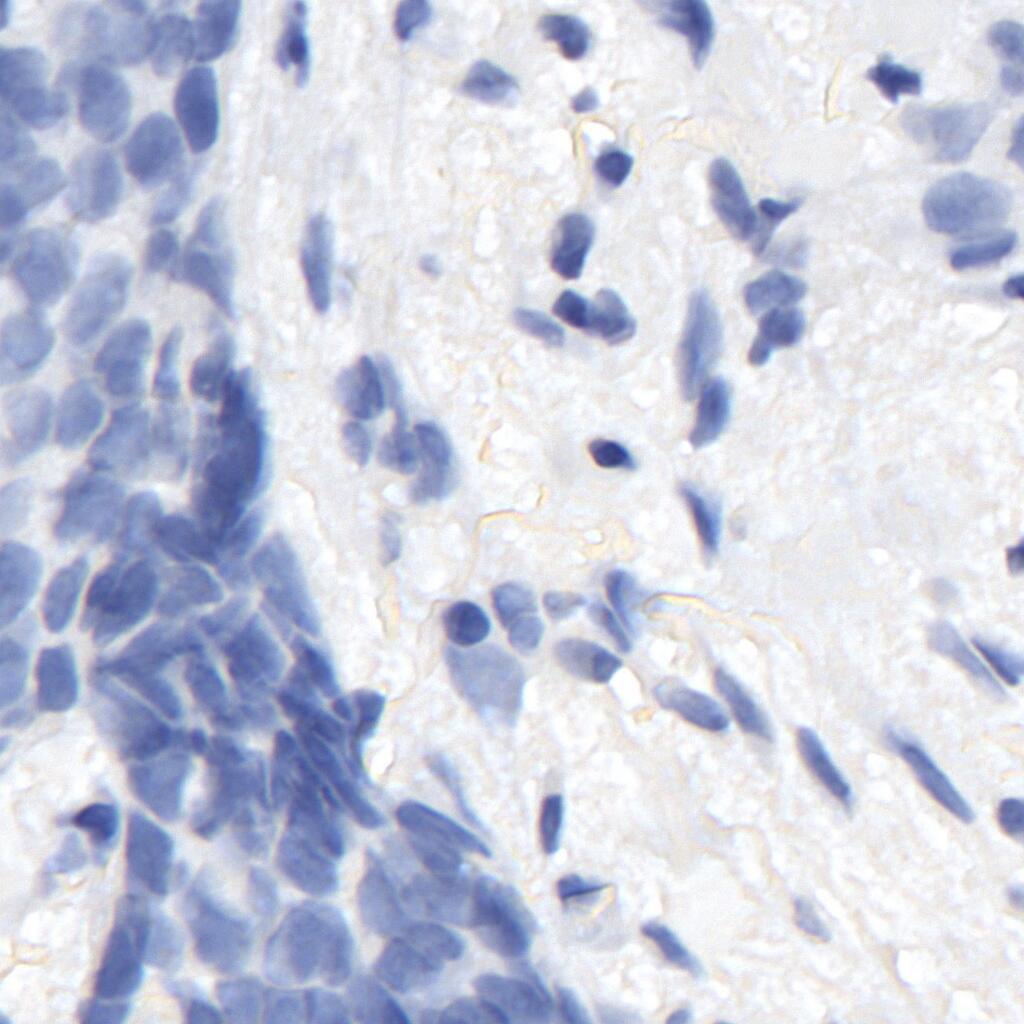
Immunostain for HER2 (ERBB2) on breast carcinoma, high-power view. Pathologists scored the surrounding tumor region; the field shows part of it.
Region's HER2 IHC score: 0
Interpretation: negative